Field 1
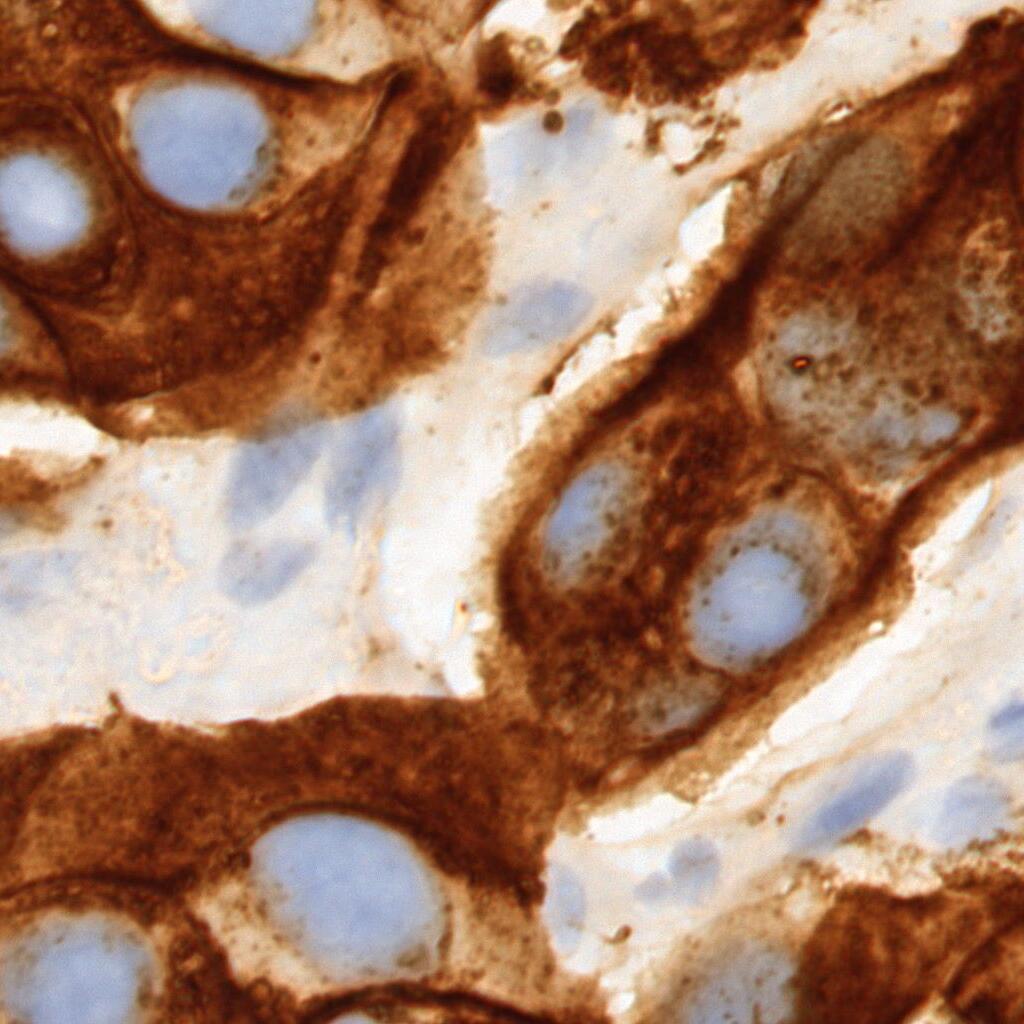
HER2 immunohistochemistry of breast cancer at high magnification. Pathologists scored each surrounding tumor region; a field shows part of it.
IHC score of the tumor region: 3+, positive. One field does not decide a patient's score, which is read over all tumor cells in the specimen.
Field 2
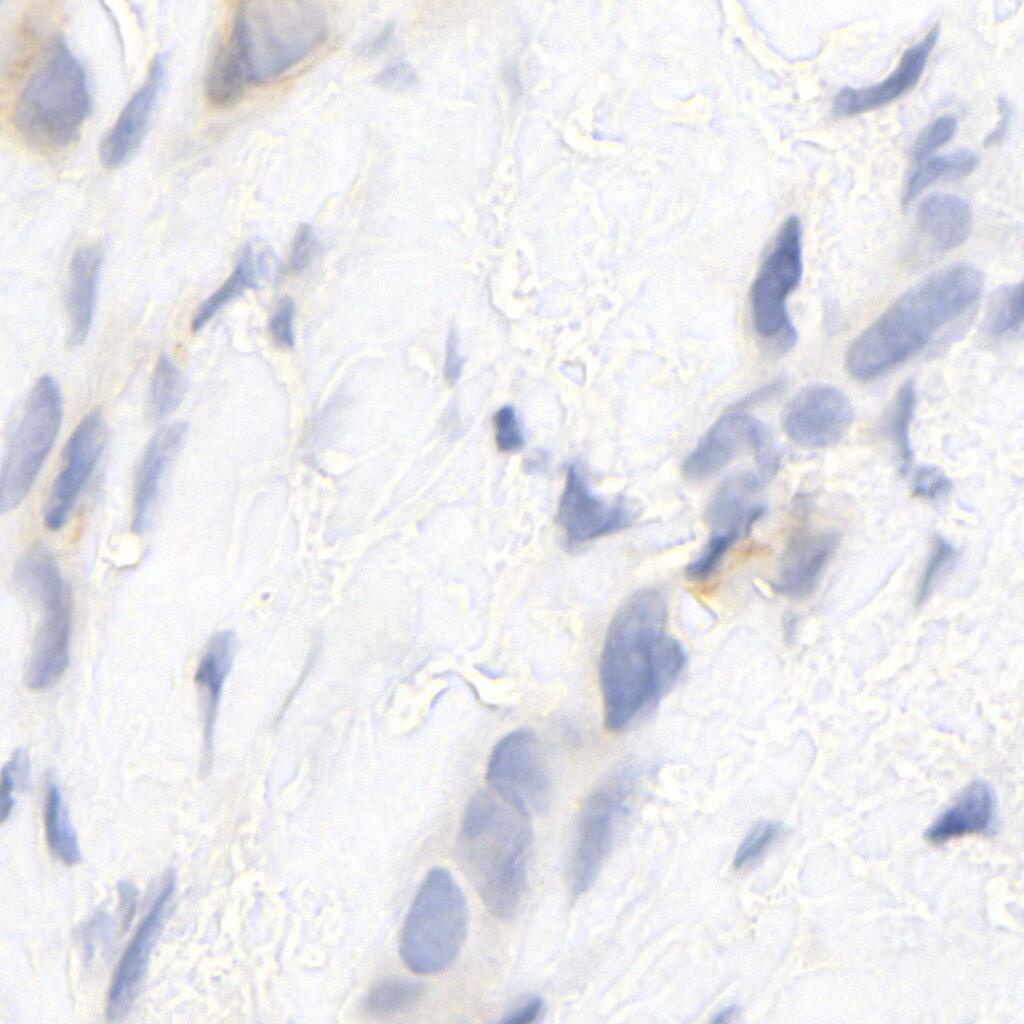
The region is negative for HER2 by immunohistochemistry (score 1+).
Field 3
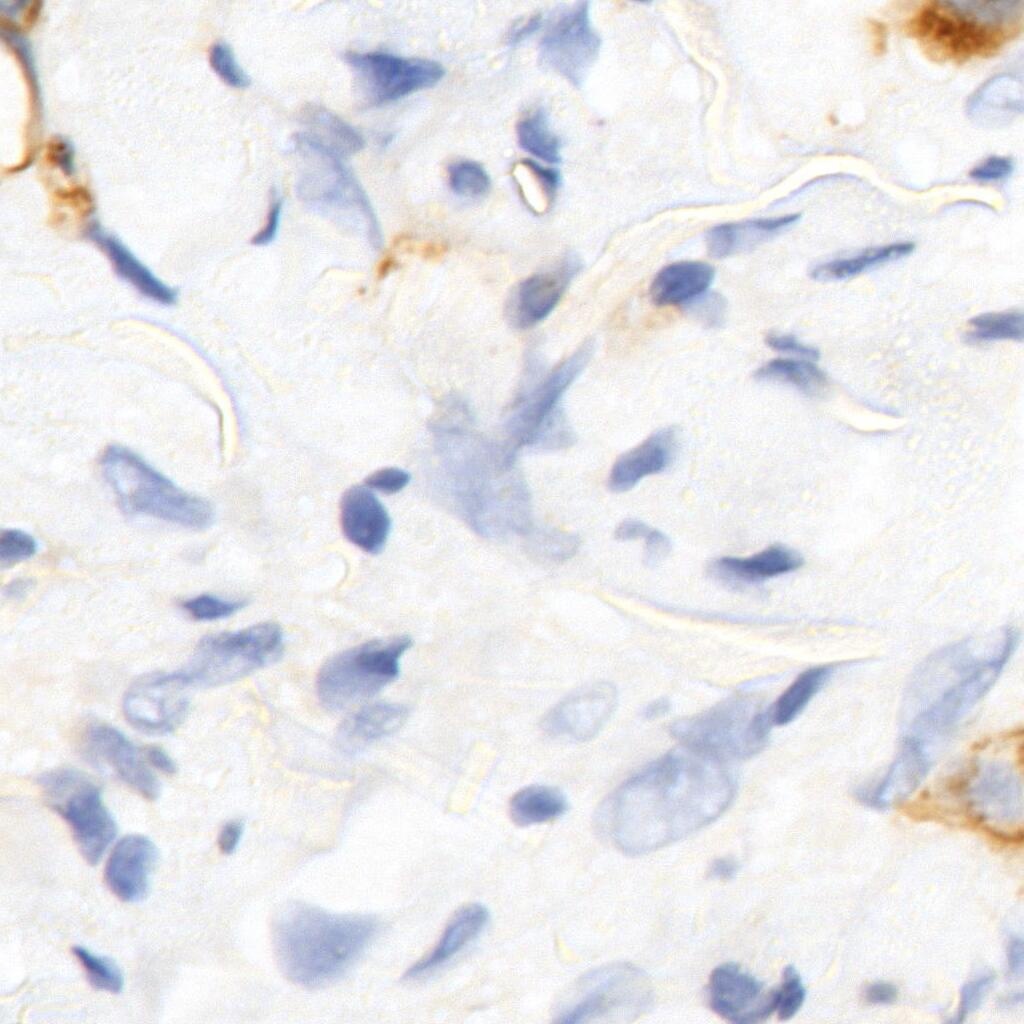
The region scores 0, which is negative.